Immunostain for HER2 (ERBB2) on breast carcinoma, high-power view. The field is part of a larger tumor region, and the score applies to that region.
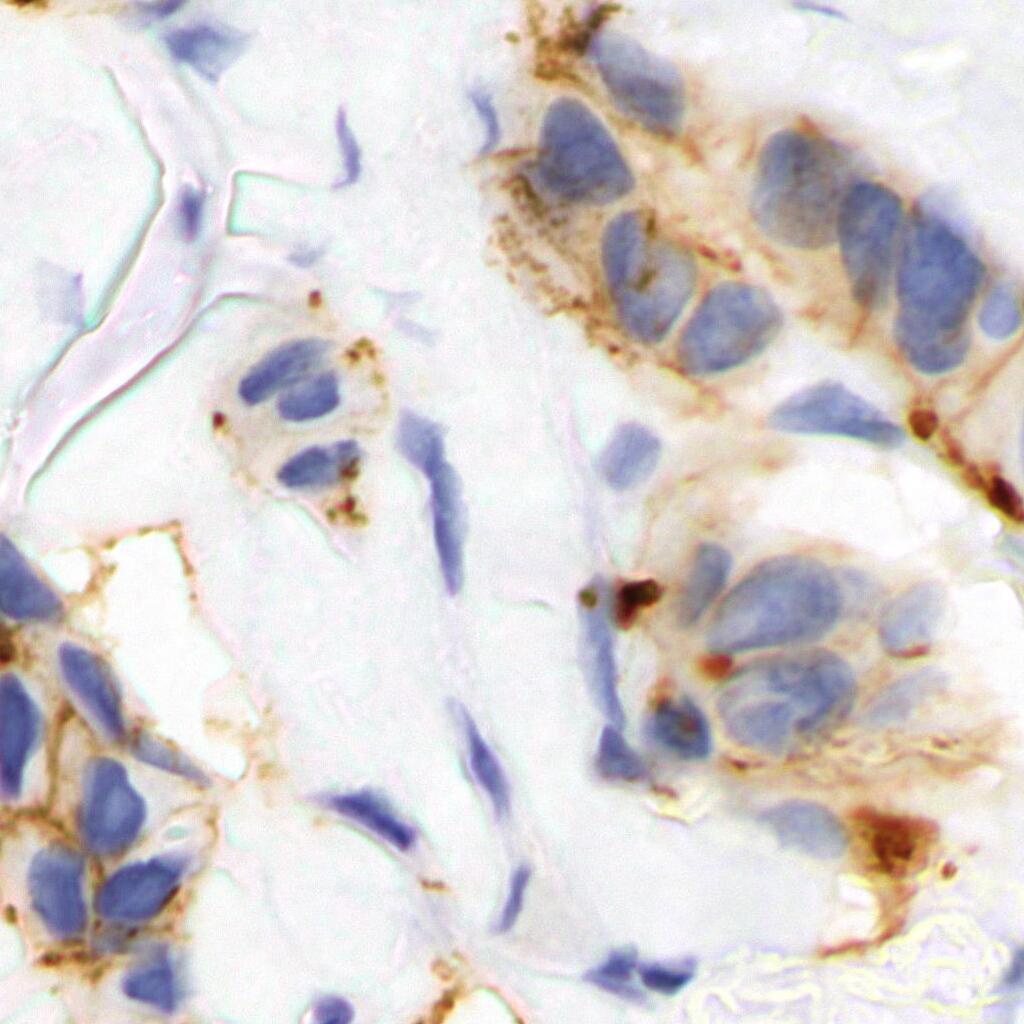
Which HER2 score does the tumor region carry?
IHC score of the tumor region: 1+, negative.